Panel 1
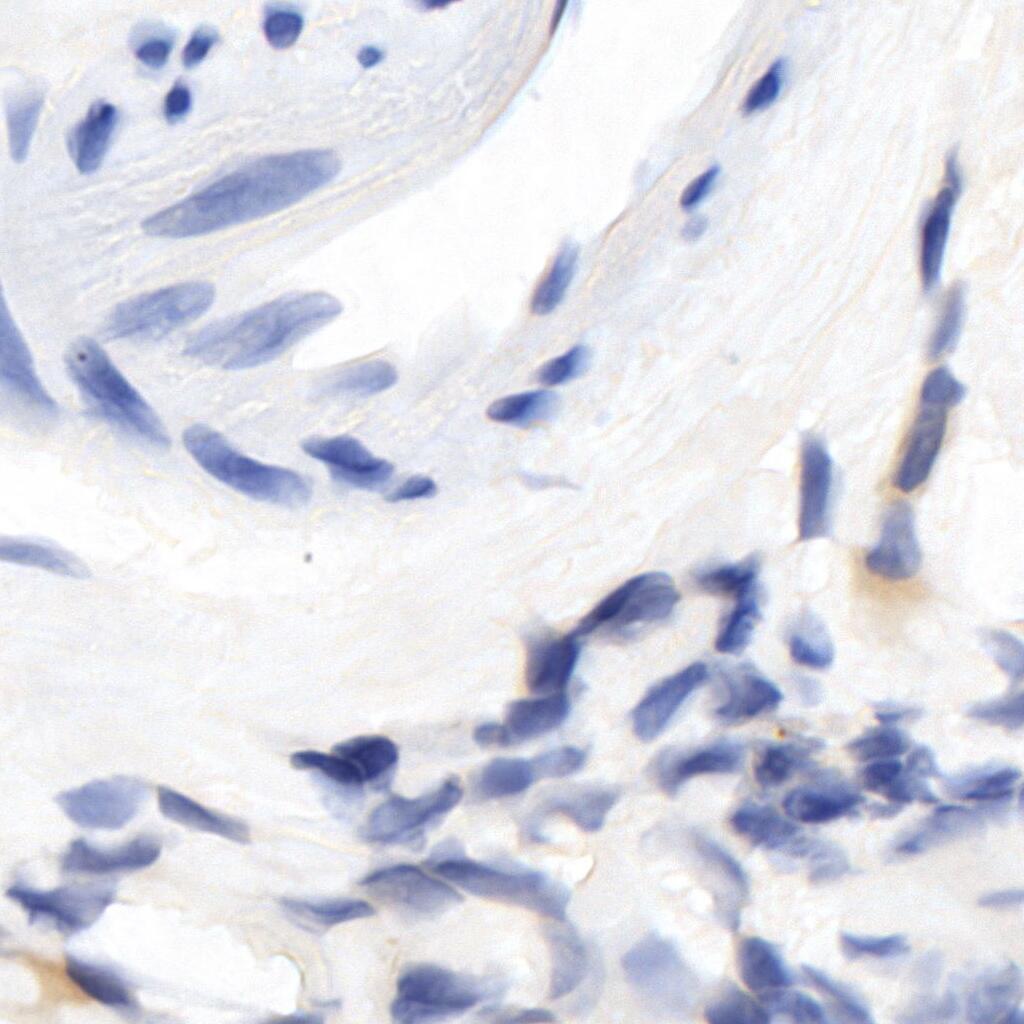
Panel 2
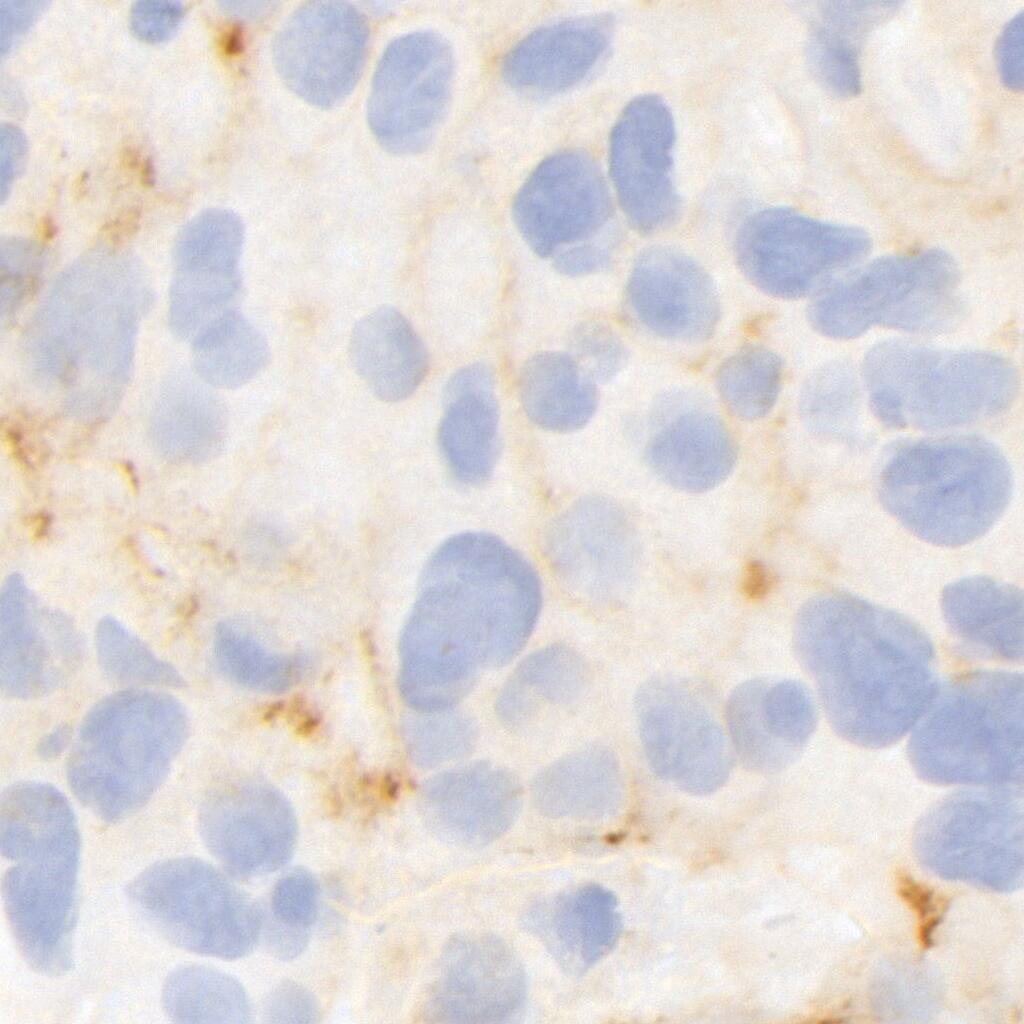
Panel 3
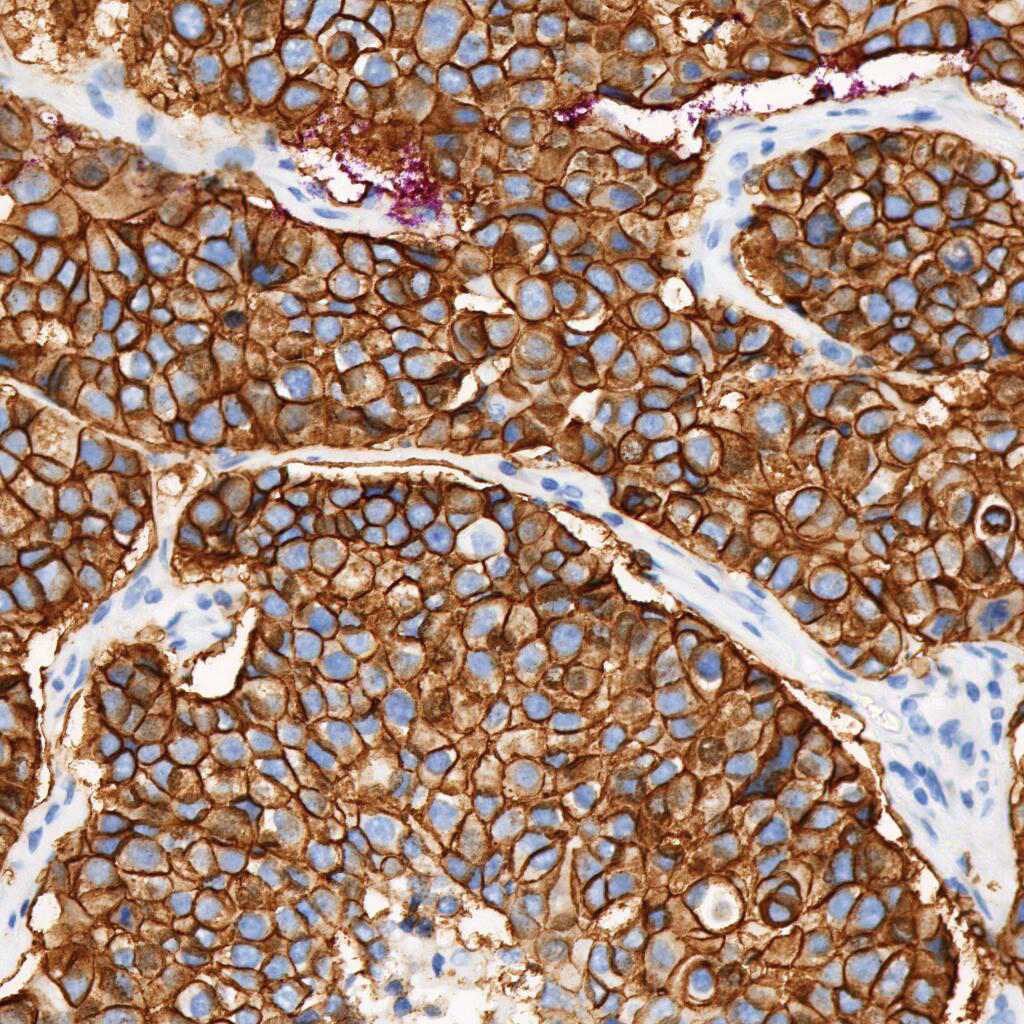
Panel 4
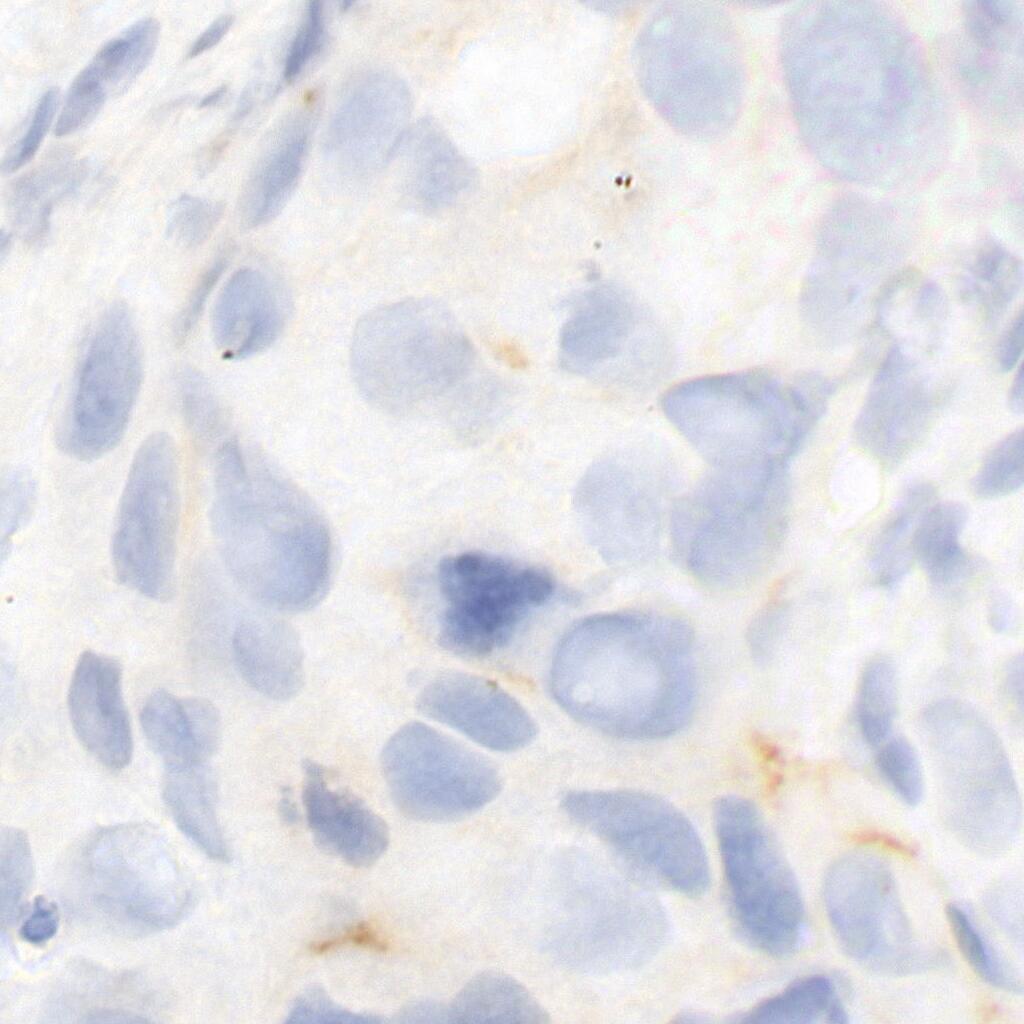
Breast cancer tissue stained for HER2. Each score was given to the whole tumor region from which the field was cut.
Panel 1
HER2 score of the region: 0 (negative).
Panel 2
Region's HER2 IHC score: 1+ (negative).
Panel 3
The region scores 3+, which is positive.
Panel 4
The region scores 0, which is negative.